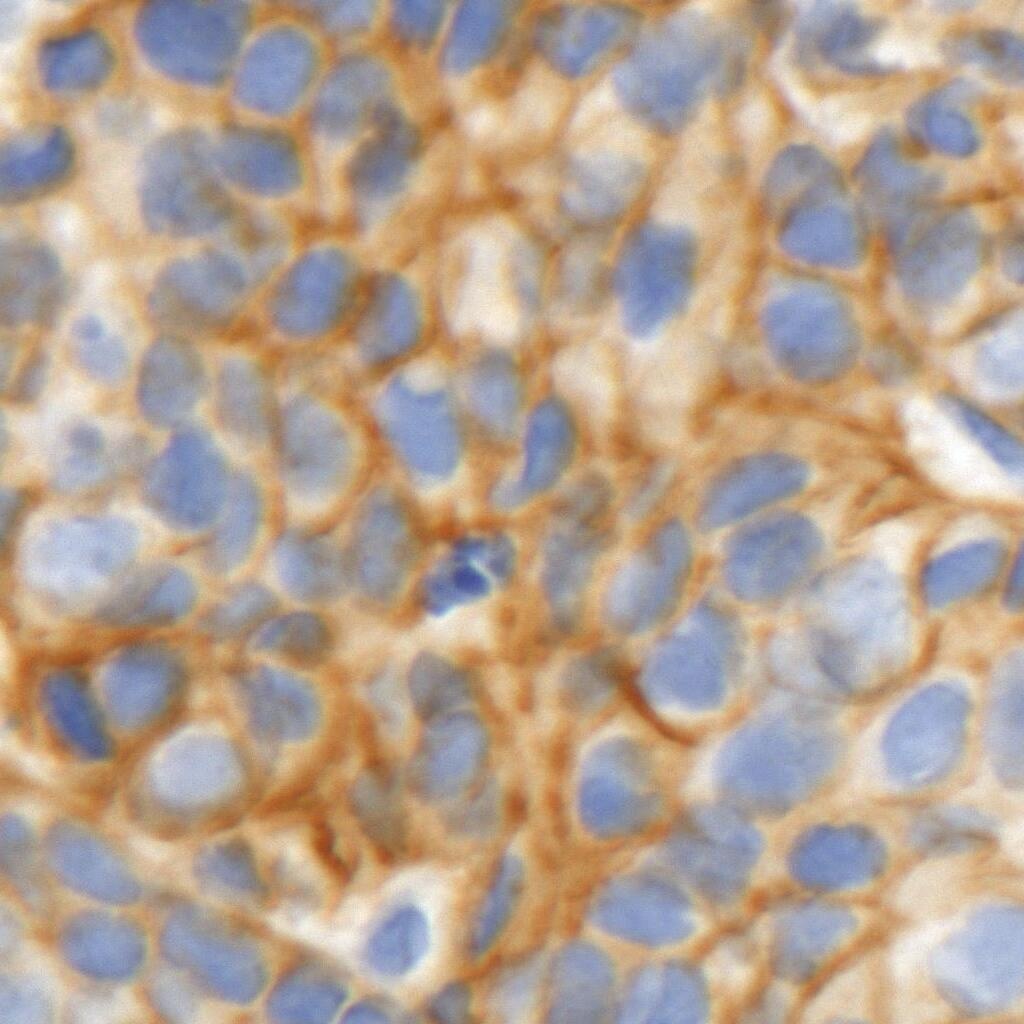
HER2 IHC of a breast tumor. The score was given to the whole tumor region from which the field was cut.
IHC score of the tumor region: 2+, equivocal. This score means weak to moderate circumferential membrane staining in over 10% of tumor cells.